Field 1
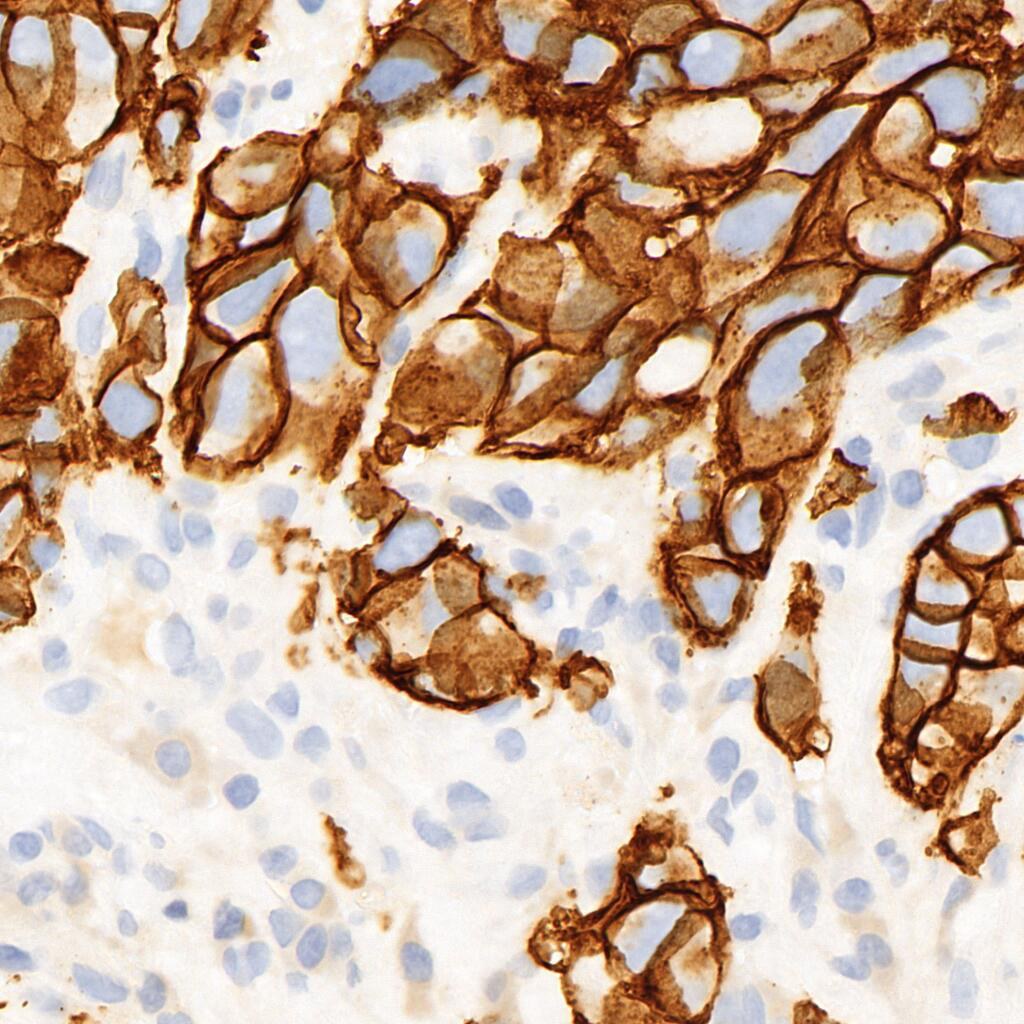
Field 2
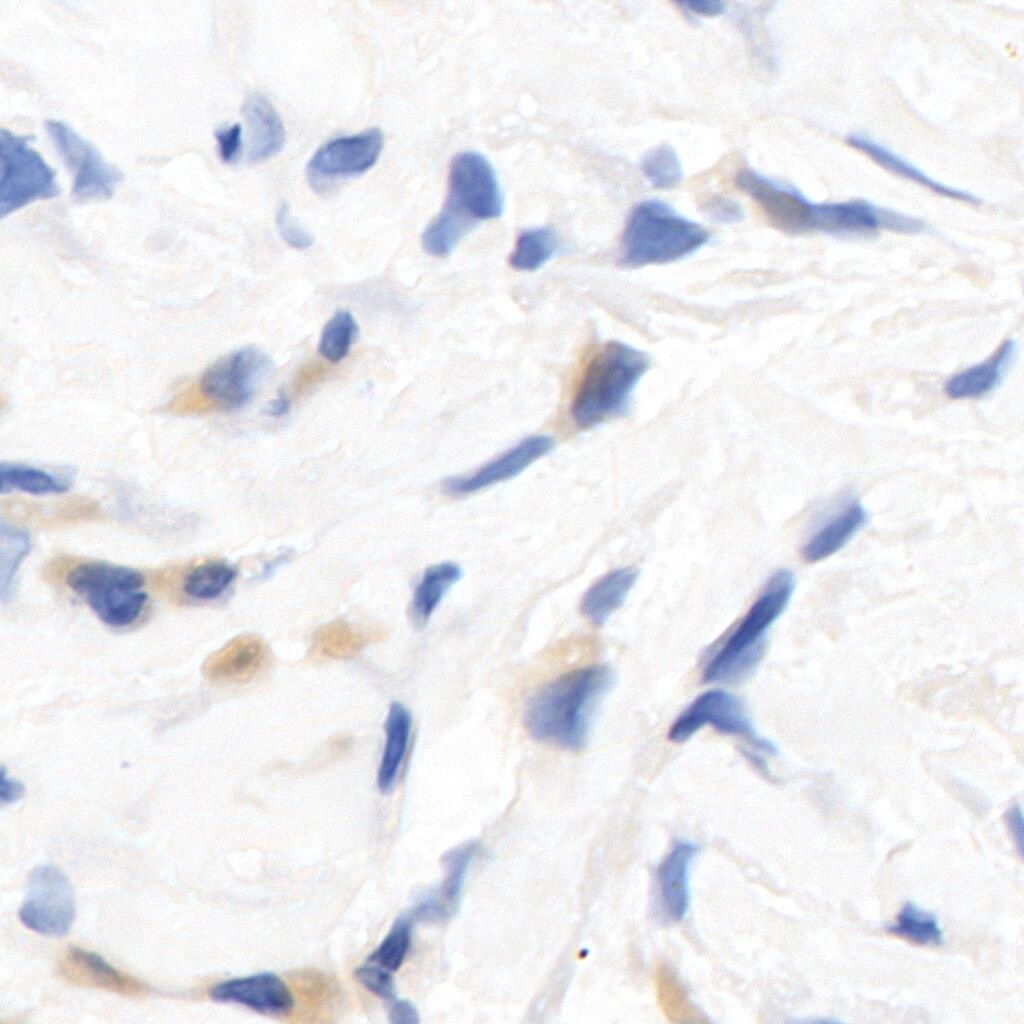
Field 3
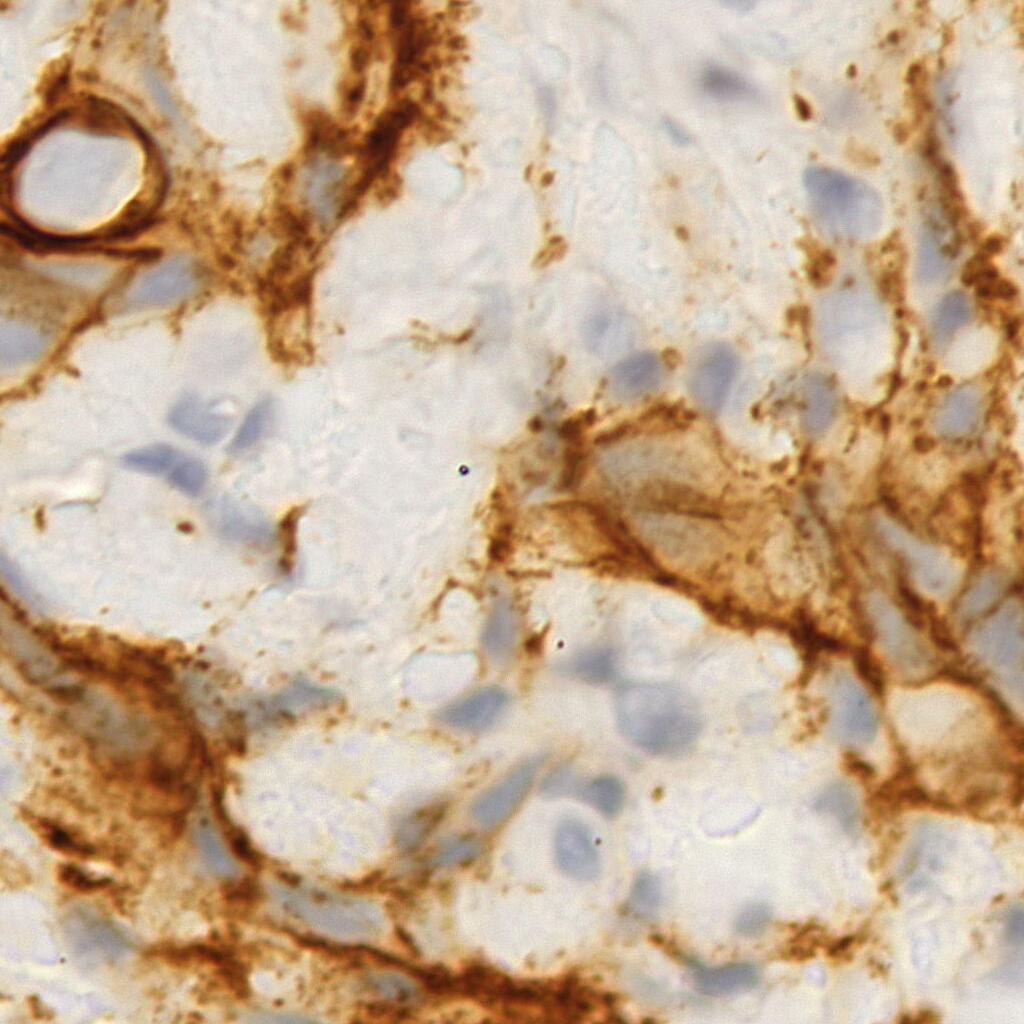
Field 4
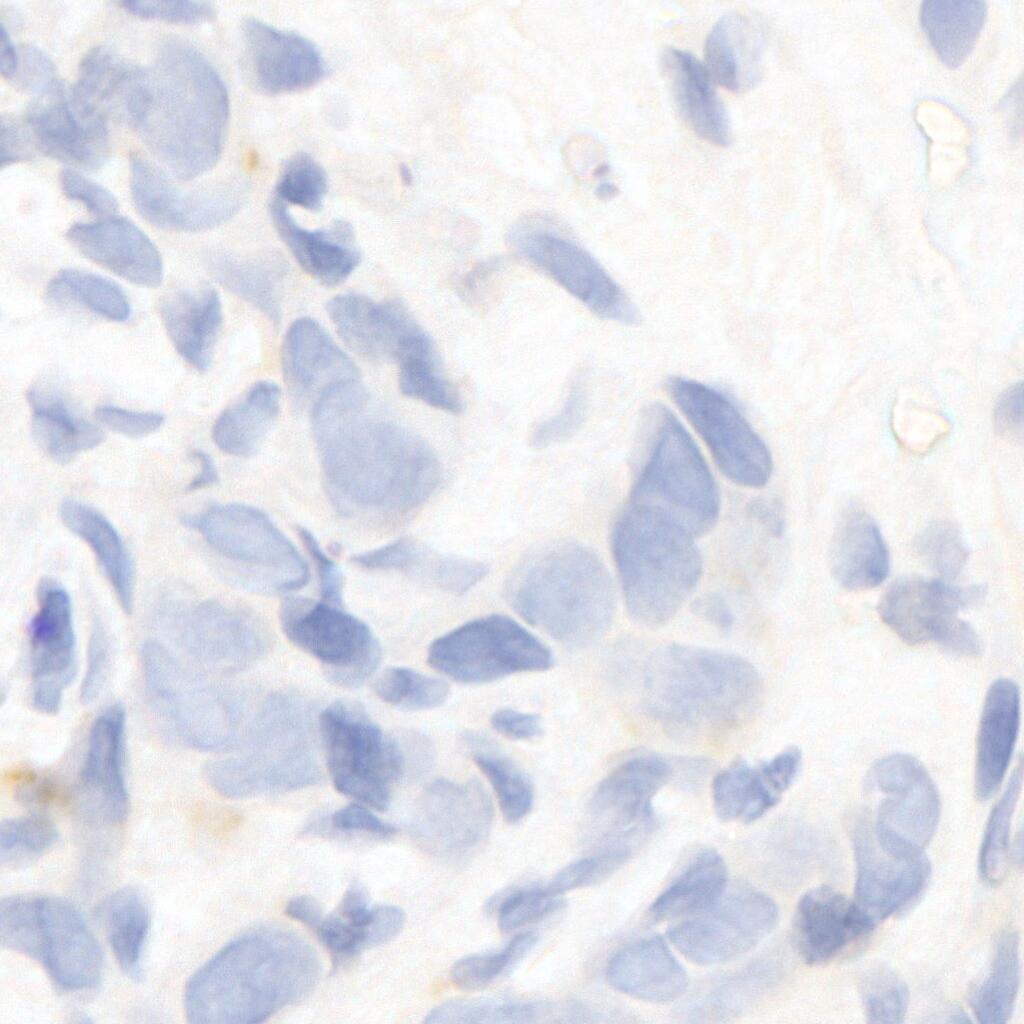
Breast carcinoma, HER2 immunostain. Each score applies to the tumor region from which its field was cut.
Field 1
Region's HER2 IHC score: 3+ (positive).
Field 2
The region is negative for HER2 by immunohistochemistry (score 0).
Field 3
IHC score of the tumor region: 3+ (positive).
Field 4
The region is negative for HER2 by immunohistochemistry (score 0).